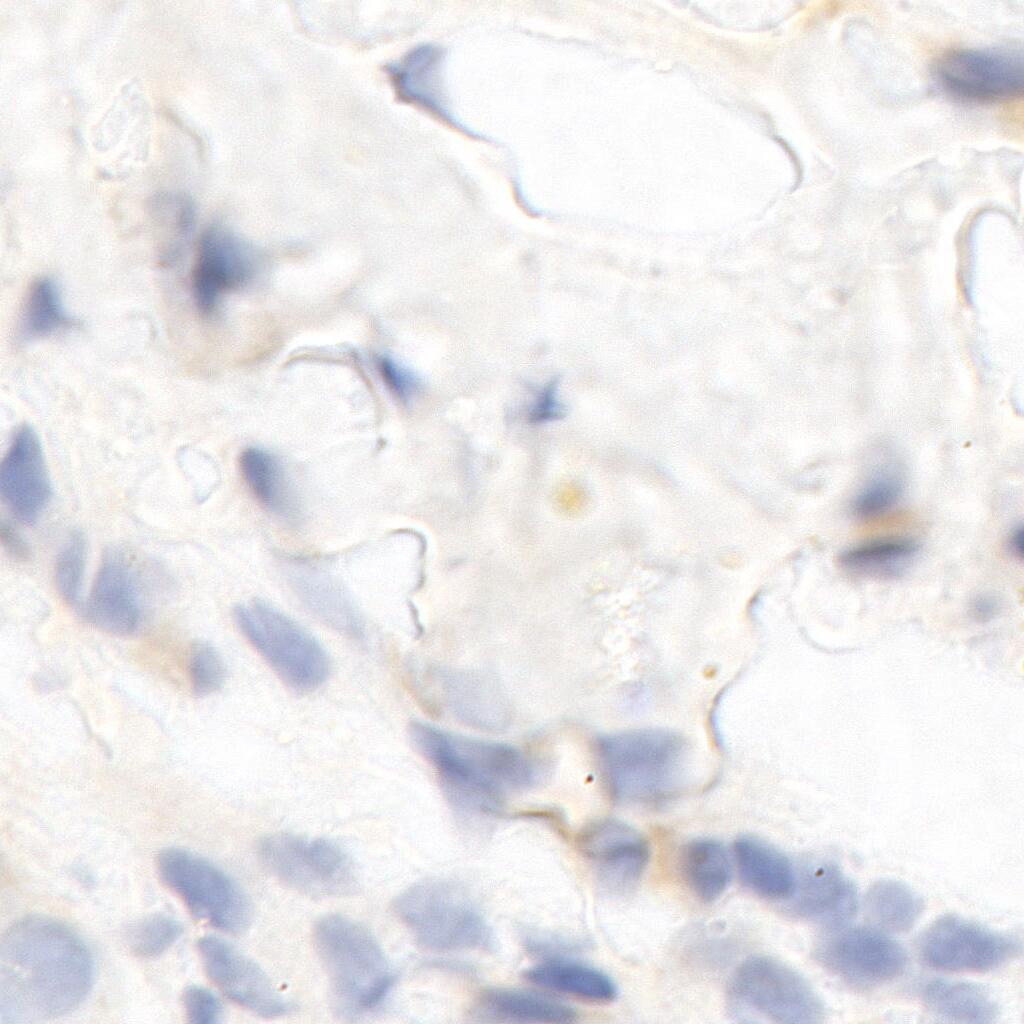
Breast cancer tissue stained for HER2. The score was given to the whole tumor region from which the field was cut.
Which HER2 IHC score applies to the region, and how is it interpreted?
The region scores 0, which is negative.